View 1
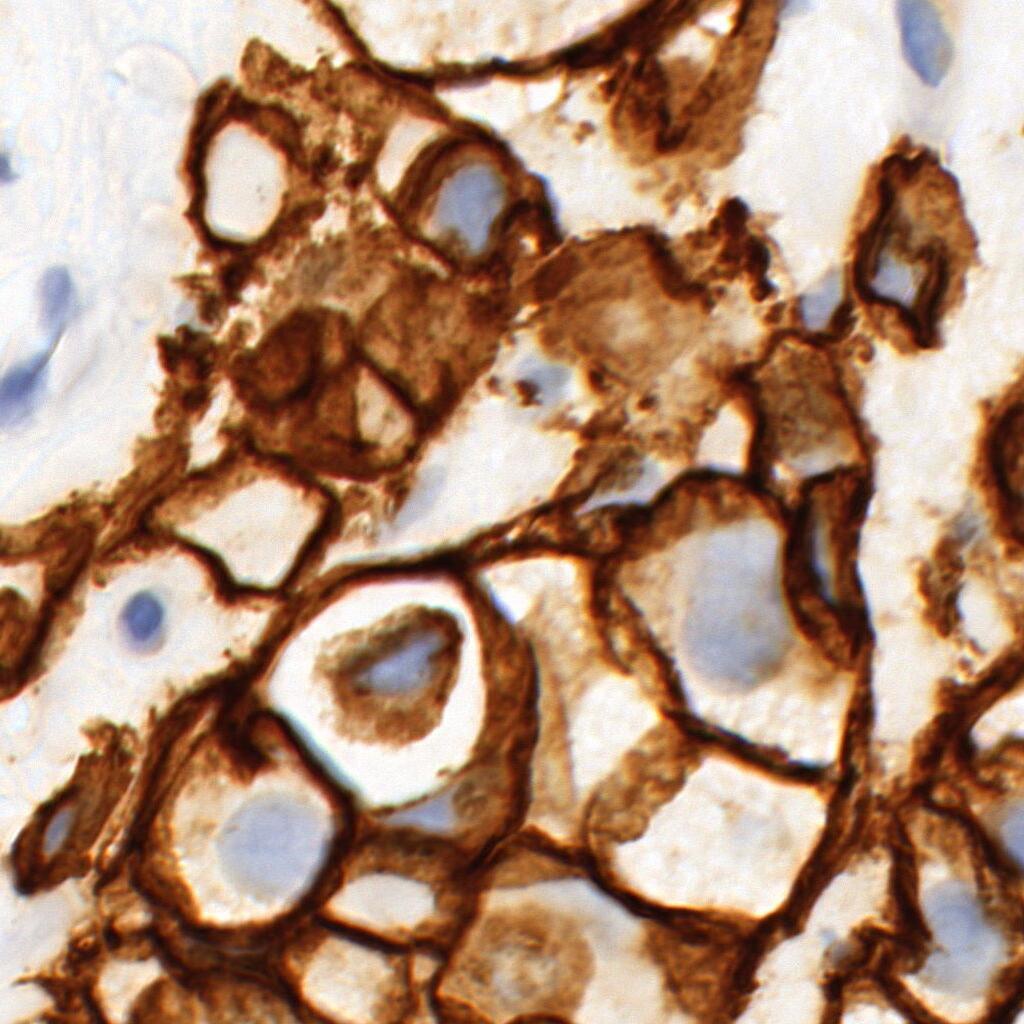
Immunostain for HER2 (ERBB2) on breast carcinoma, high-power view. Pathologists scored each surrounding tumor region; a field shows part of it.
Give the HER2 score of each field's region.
The region scores 3+, which is positive.
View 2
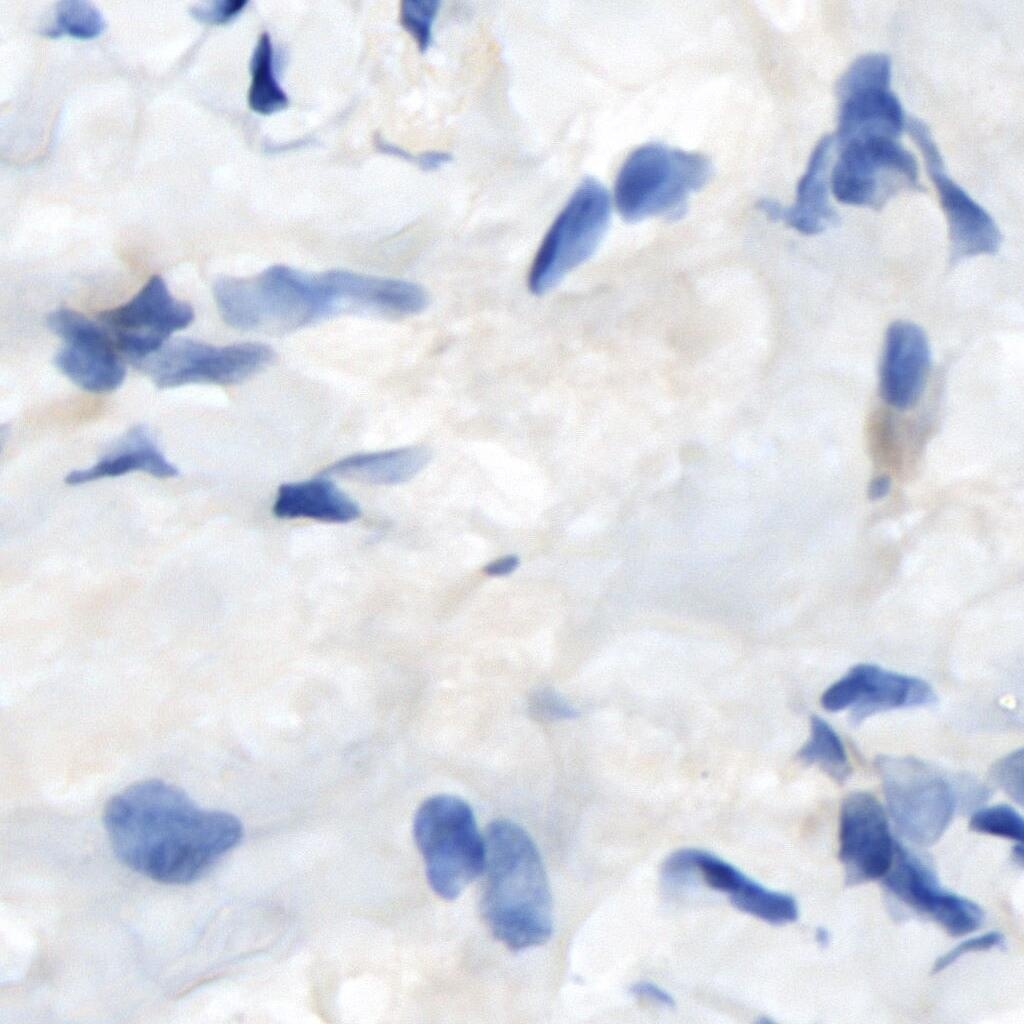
HER2 score of the region: 0 (negative).
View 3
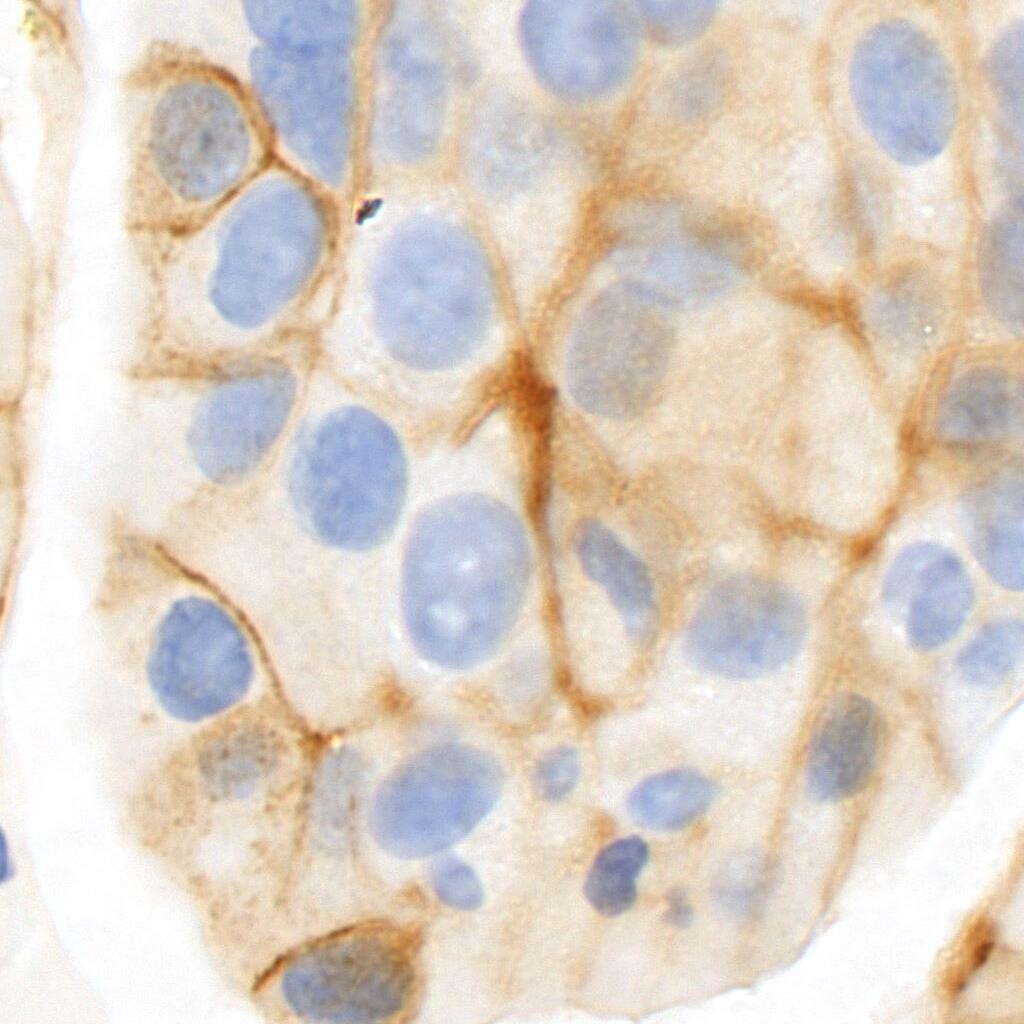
Region's HER2 IHC score: 2+ (equivocal).
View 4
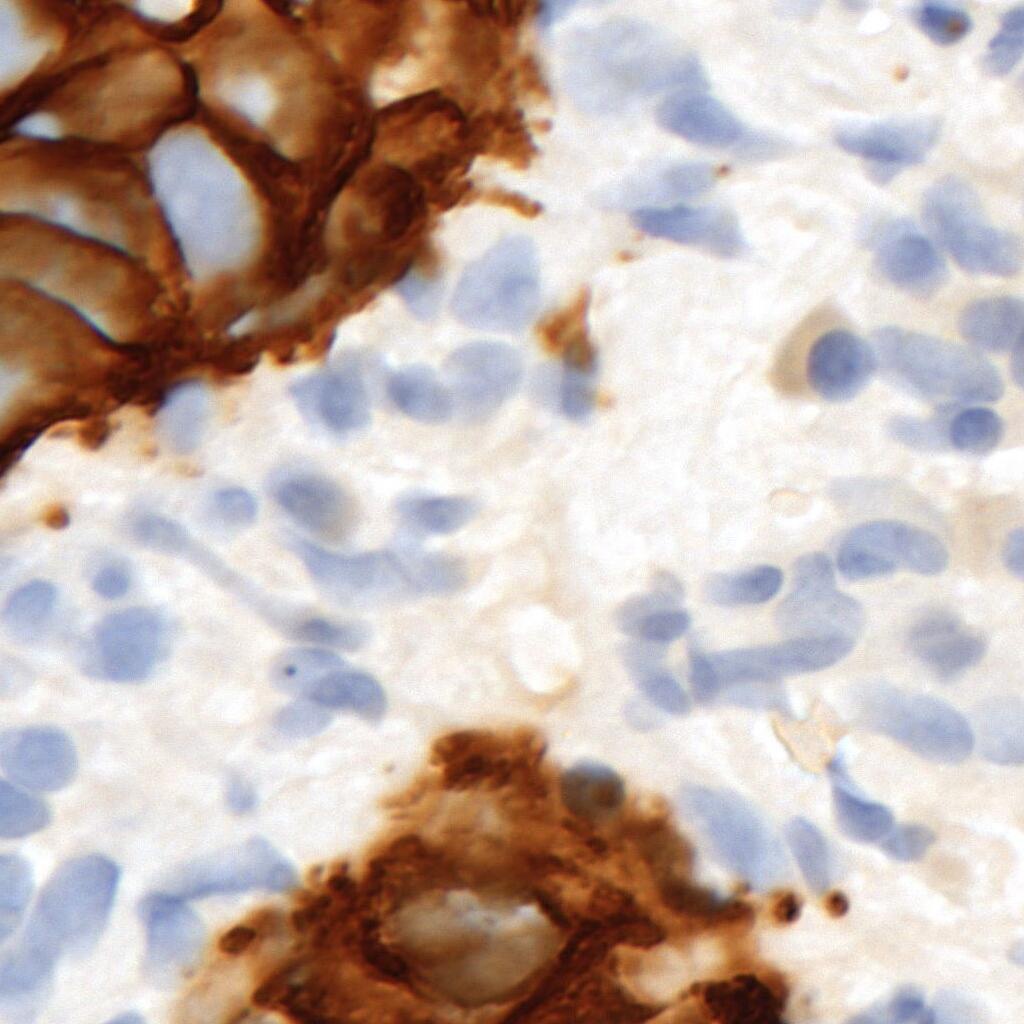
IHC score of the tumor region: 3+, positive.